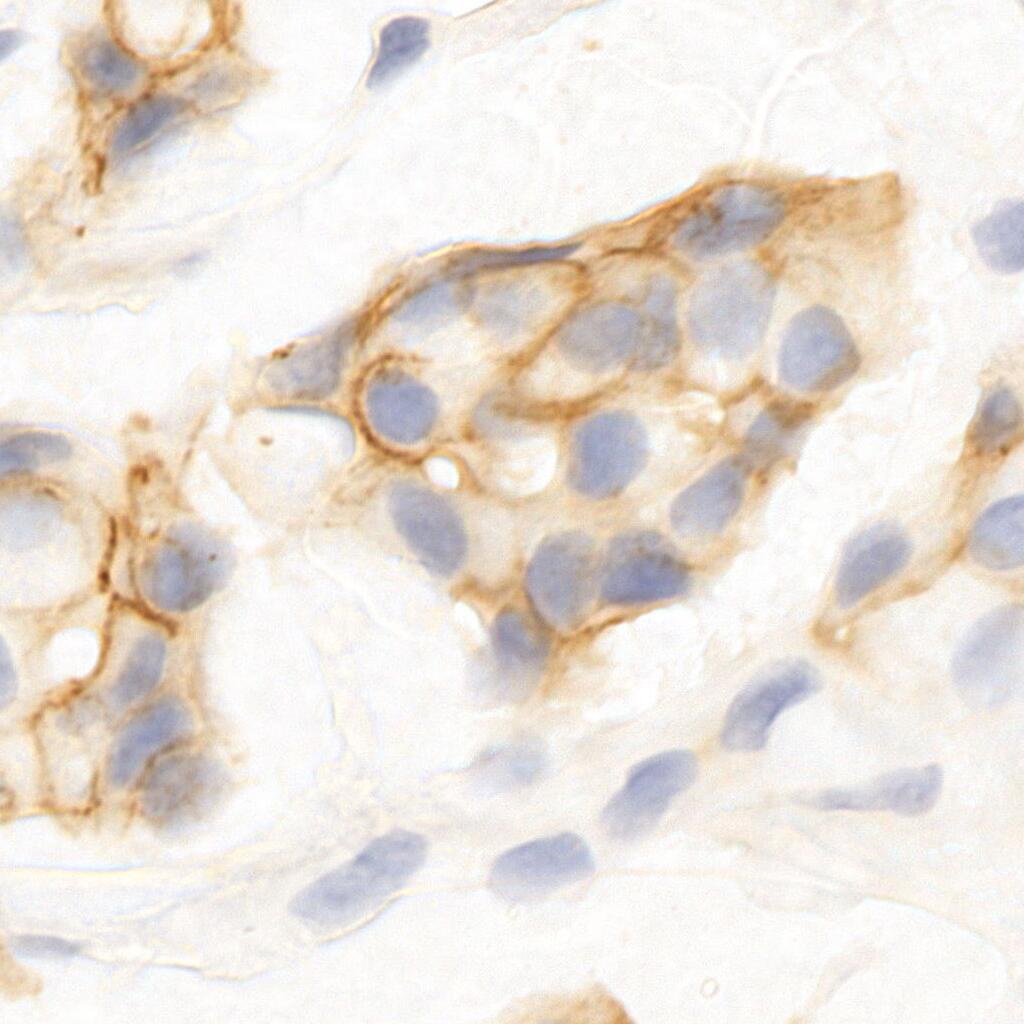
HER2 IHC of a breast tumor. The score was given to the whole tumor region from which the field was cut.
IHC score of the tumor region: 1+
Interpretation: negative